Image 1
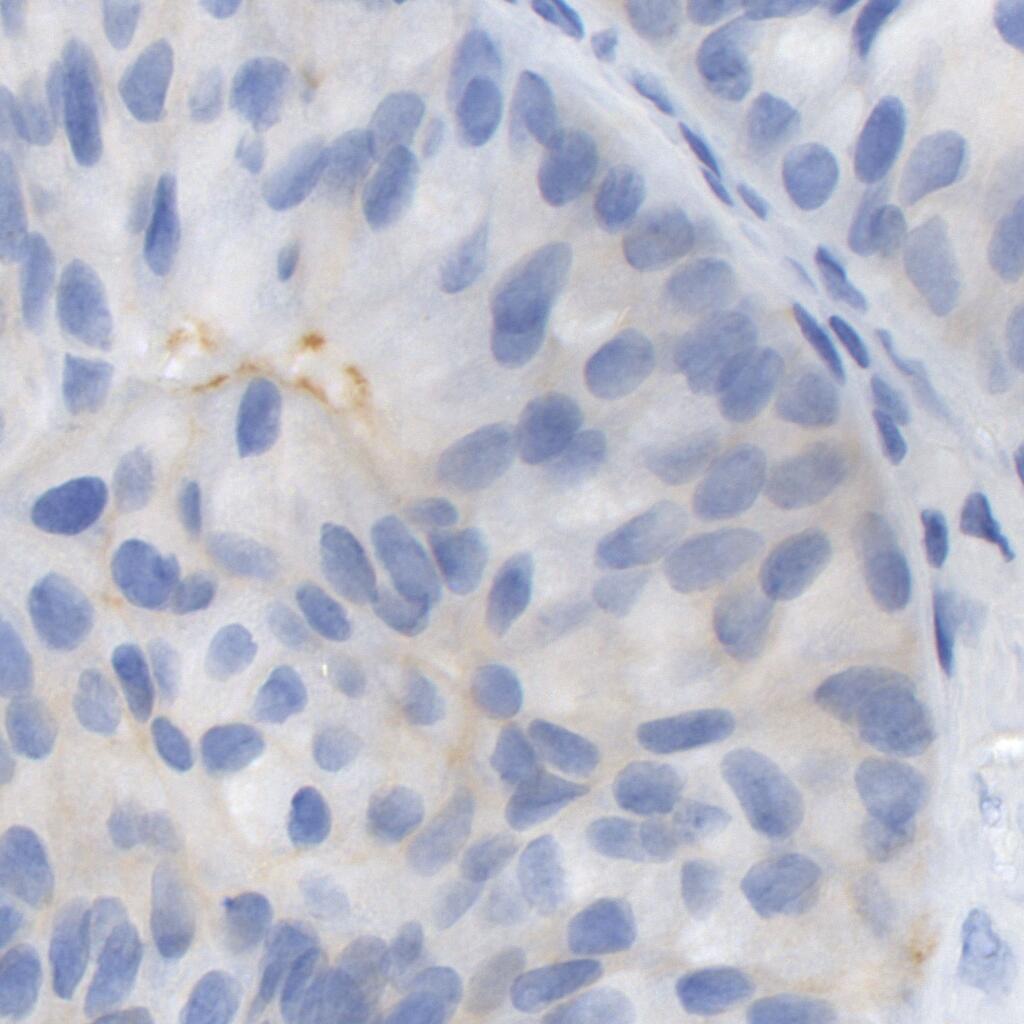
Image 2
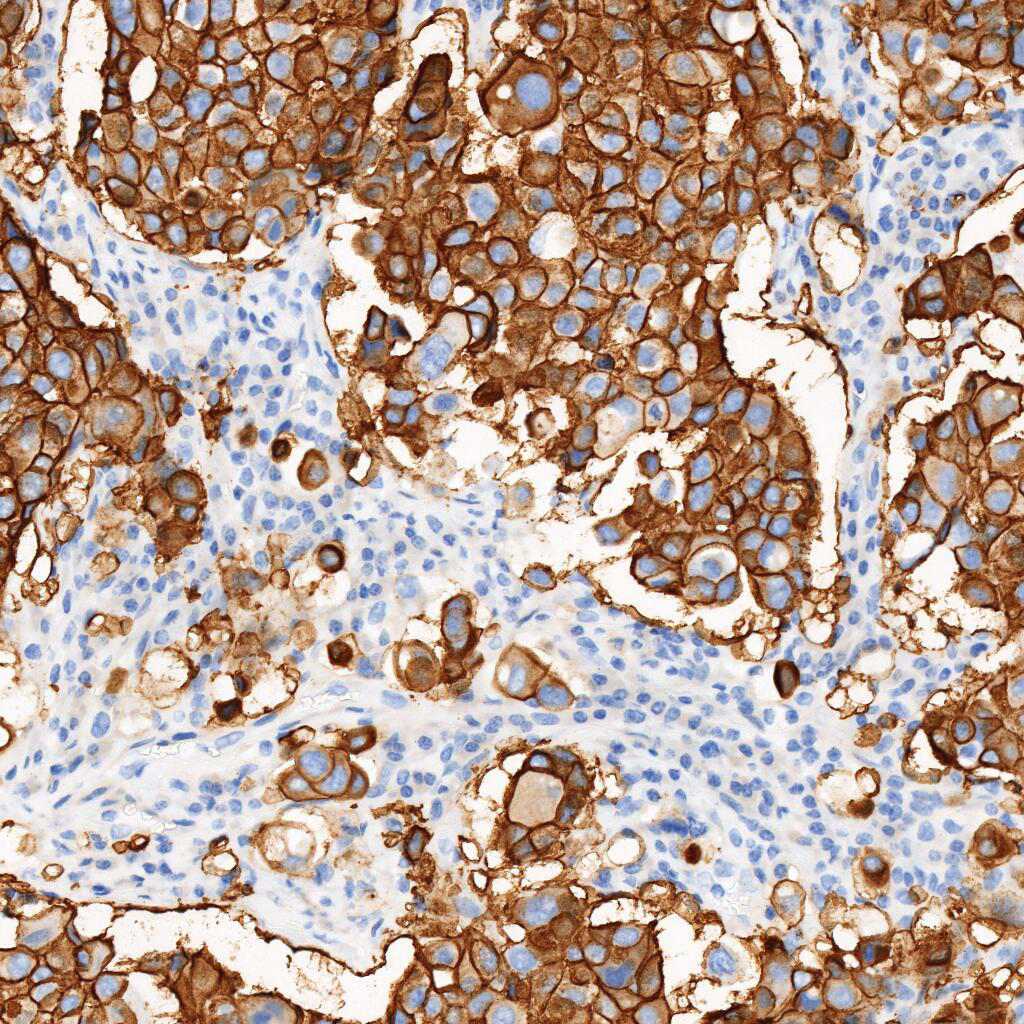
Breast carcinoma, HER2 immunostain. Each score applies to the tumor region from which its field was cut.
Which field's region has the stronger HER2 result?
The region of Image 2 (3+) scores higher than the region of Image 1 (0).
Image 1: negative.
Image 2: positive.